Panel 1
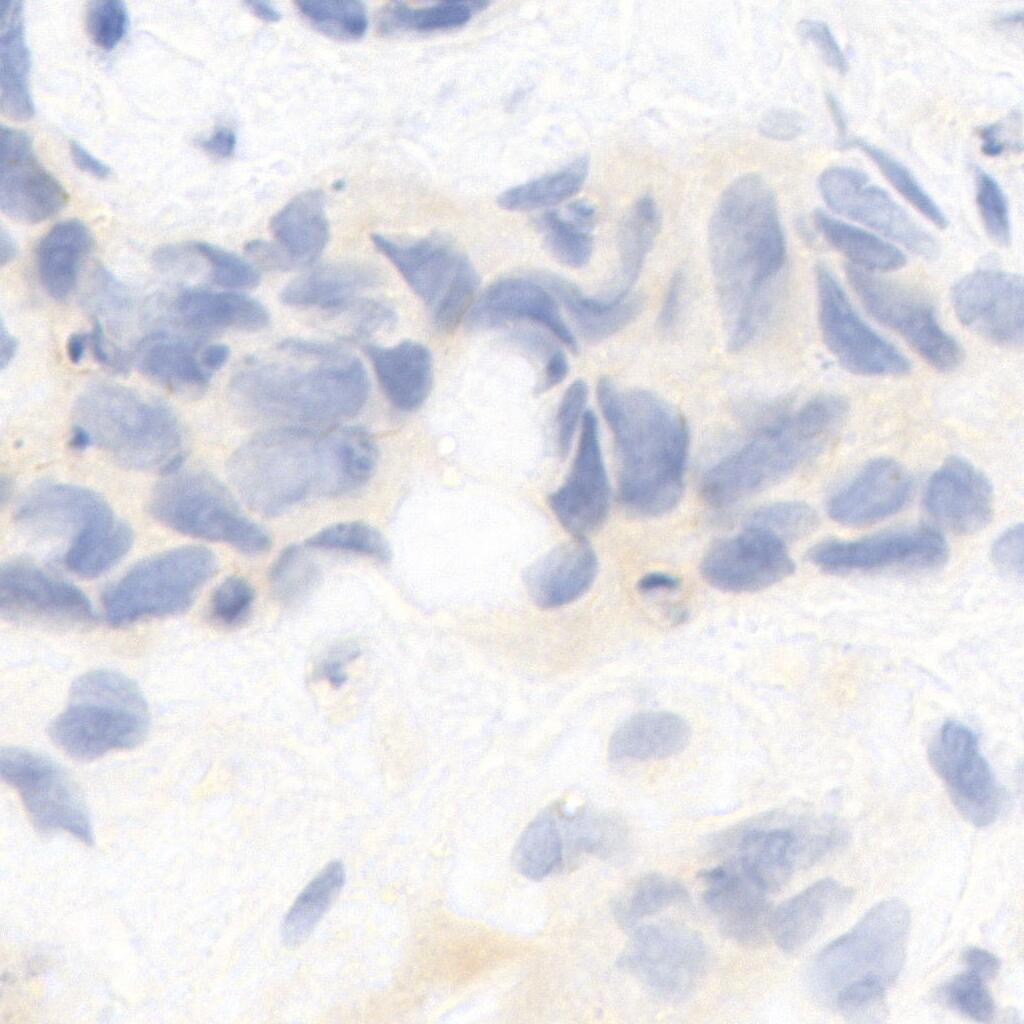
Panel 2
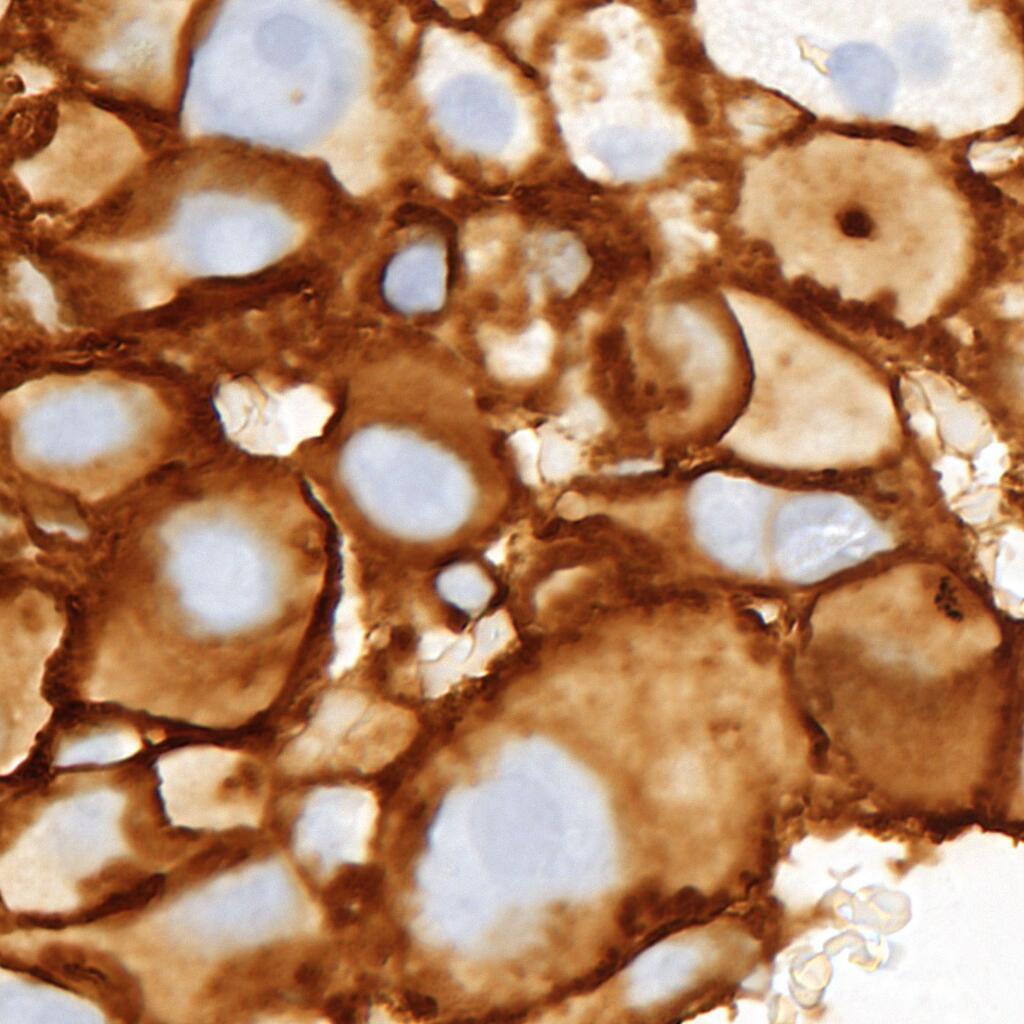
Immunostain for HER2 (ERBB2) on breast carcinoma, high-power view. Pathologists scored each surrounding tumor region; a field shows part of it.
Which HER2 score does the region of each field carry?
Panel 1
The region scores 0, which is negative.
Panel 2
IHC score of the tumor region: 3+, positive.